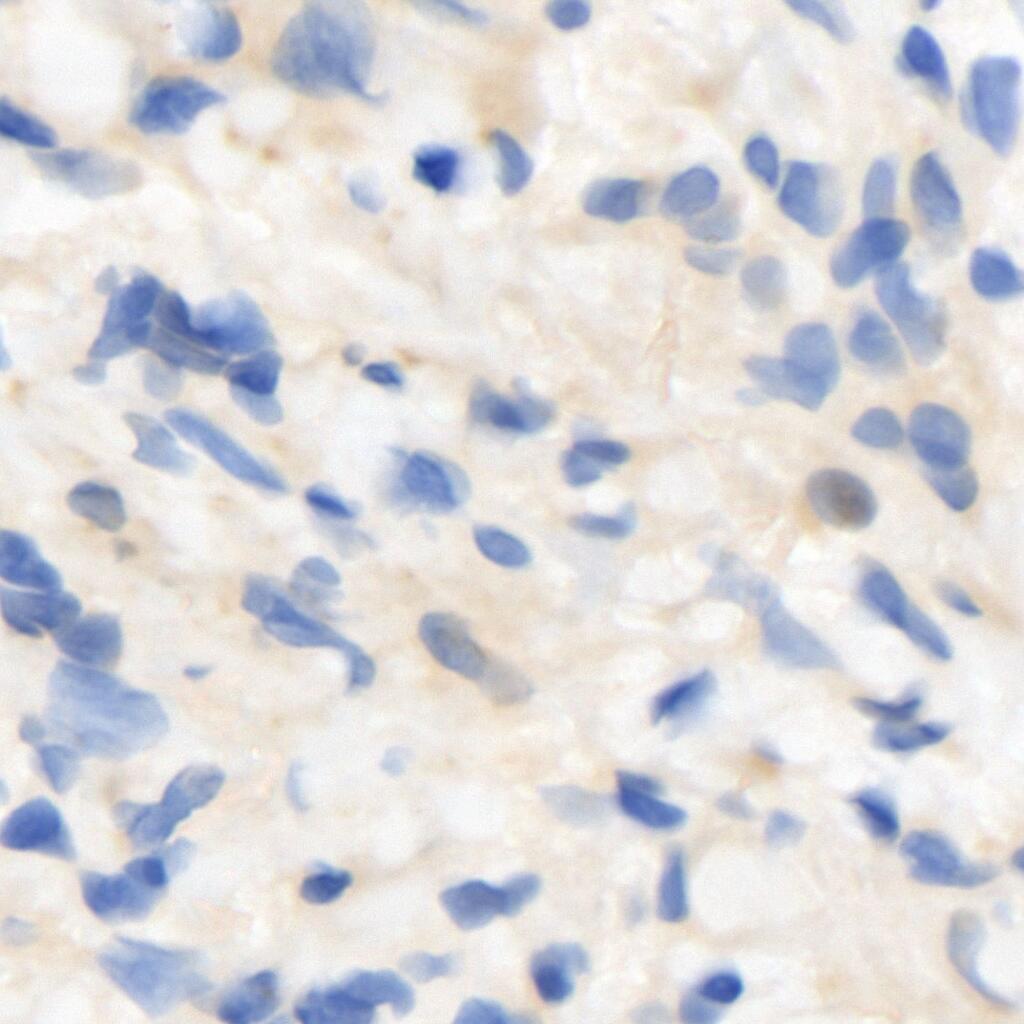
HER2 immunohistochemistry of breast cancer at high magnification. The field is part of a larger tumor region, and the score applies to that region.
HER2 score of the region: 0 (negative). A patient's HER2 score is read over the whole tumor, not one field.